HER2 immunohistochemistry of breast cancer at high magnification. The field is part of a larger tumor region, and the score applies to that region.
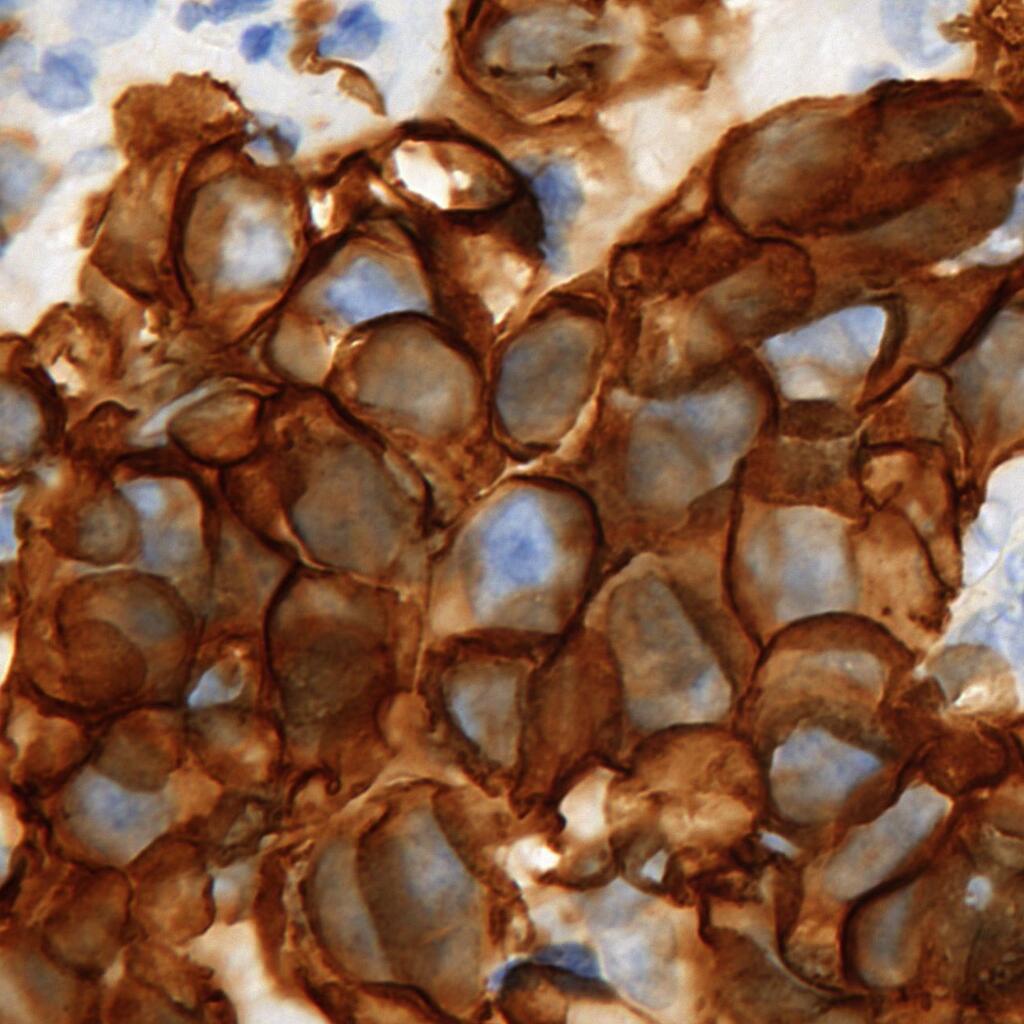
{"region_her2_ihc_score": "3+", "interpretation": "positive"}